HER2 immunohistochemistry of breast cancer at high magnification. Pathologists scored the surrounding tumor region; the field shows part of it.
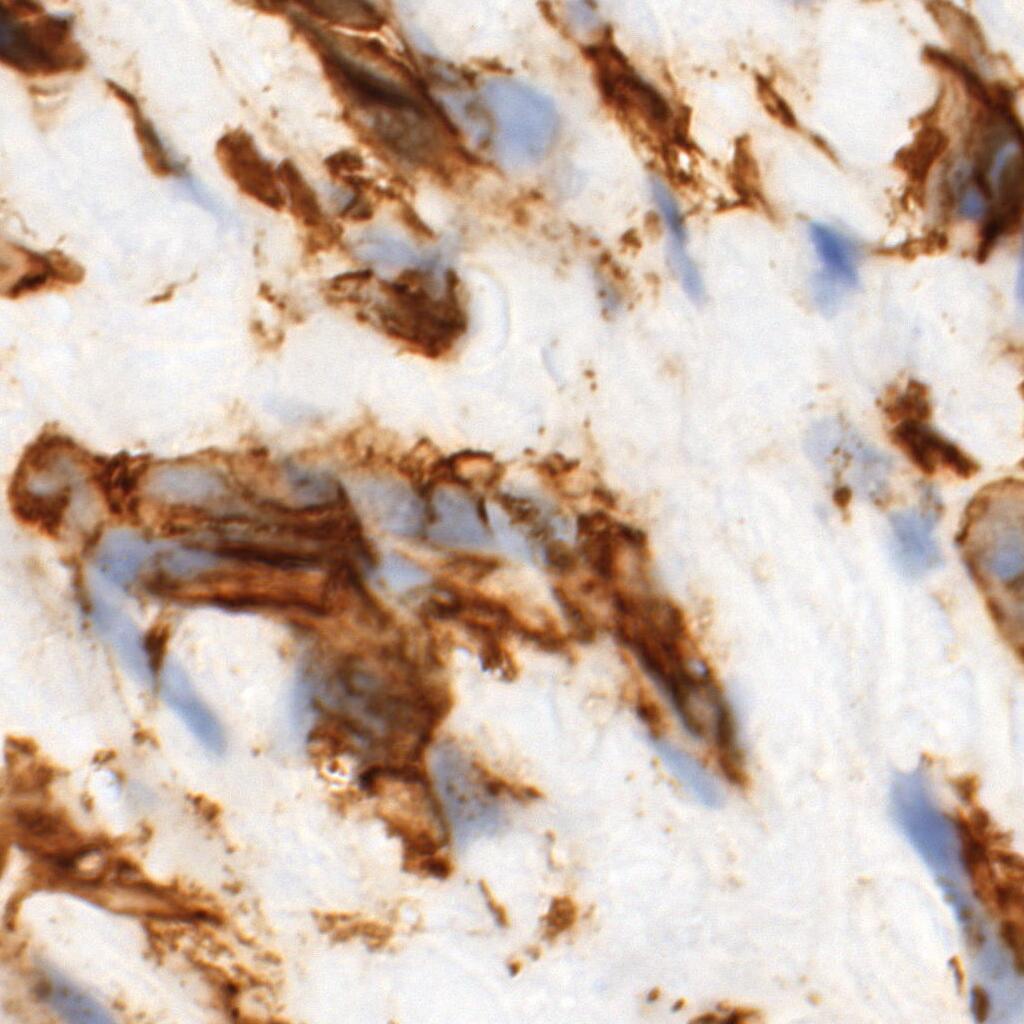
{"region_her2_ihc_score": "3+", "interpretation": "positive"}